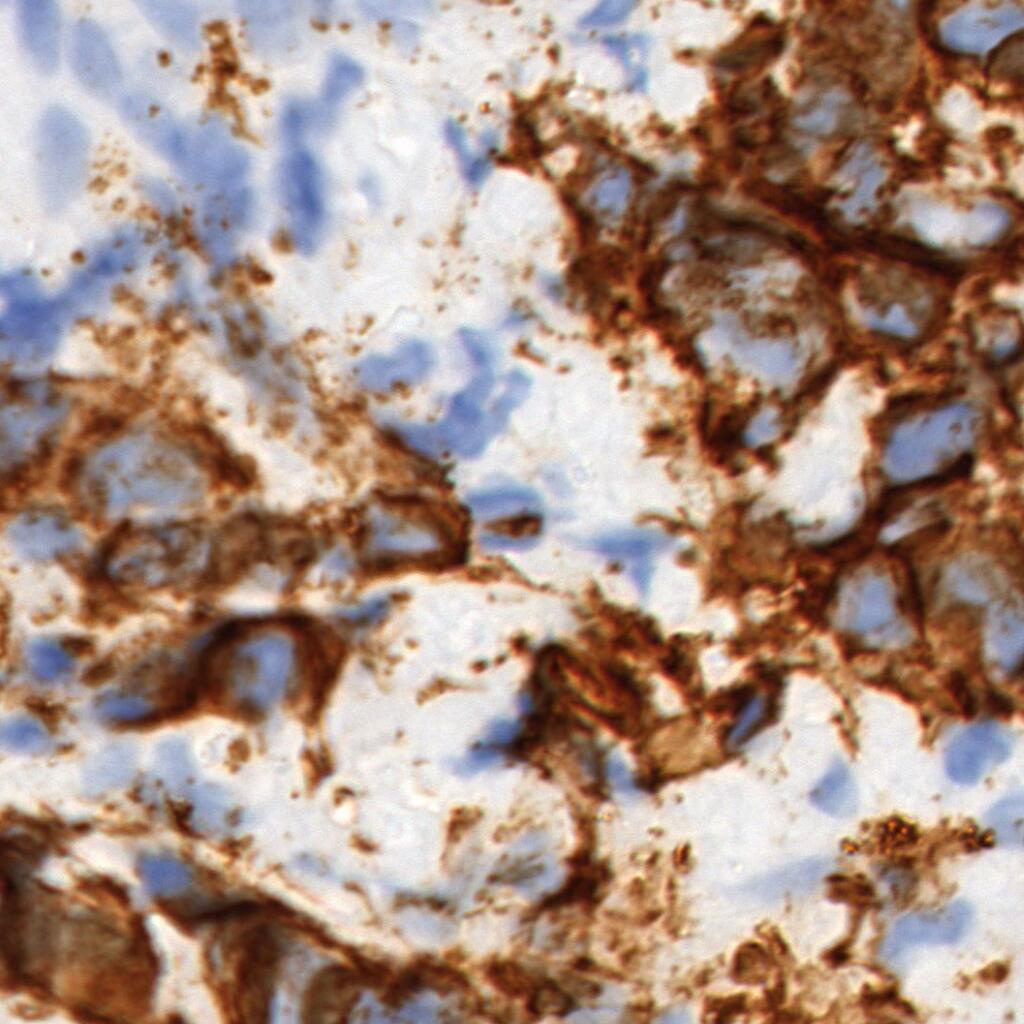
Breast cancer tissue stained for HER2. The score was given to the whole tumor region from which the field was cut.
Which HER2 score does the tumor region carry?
The region scores 3+, a score defined as strong, complete circumferential membrane staining in more than 10% of tumor cells. The result is positive.